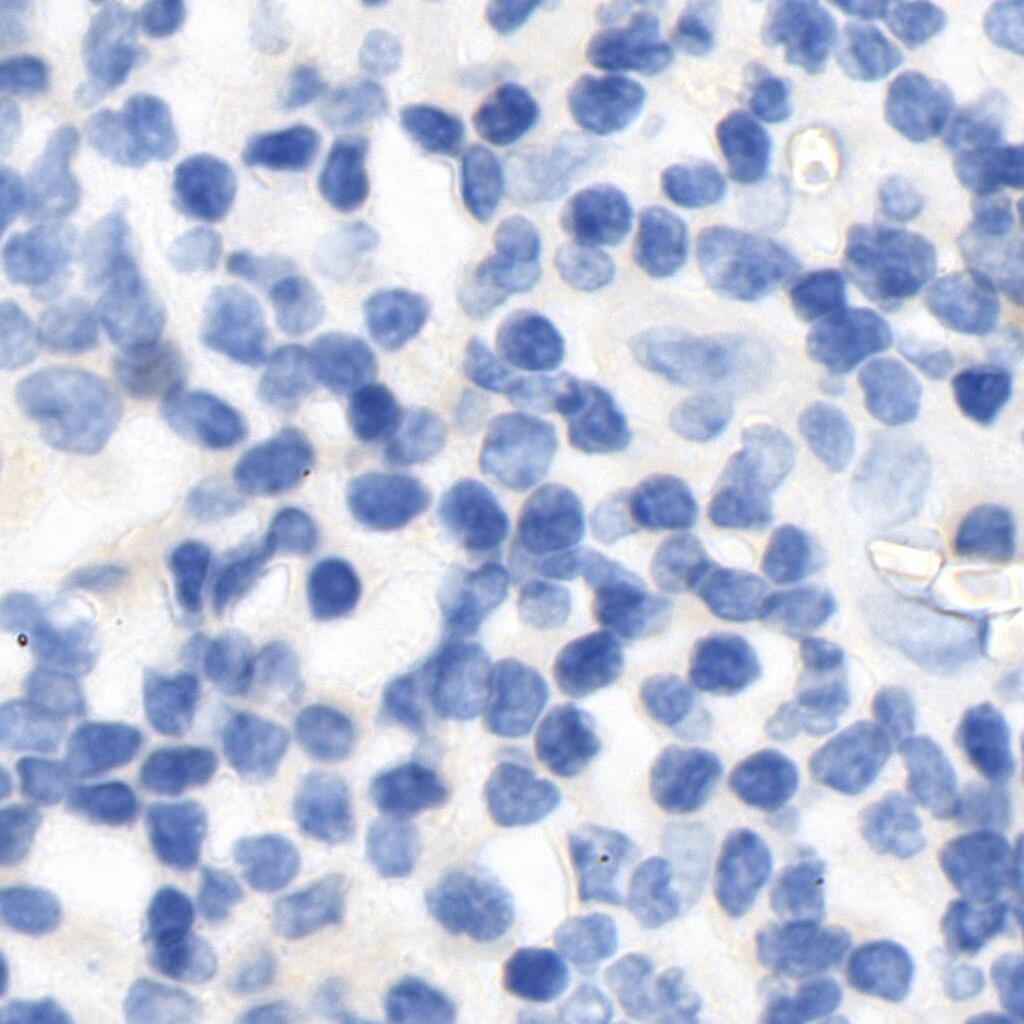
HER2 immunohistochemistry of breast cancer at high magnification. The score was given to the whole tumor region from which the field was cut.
{"region_her2_score": "0", "interpretation": "negative"}